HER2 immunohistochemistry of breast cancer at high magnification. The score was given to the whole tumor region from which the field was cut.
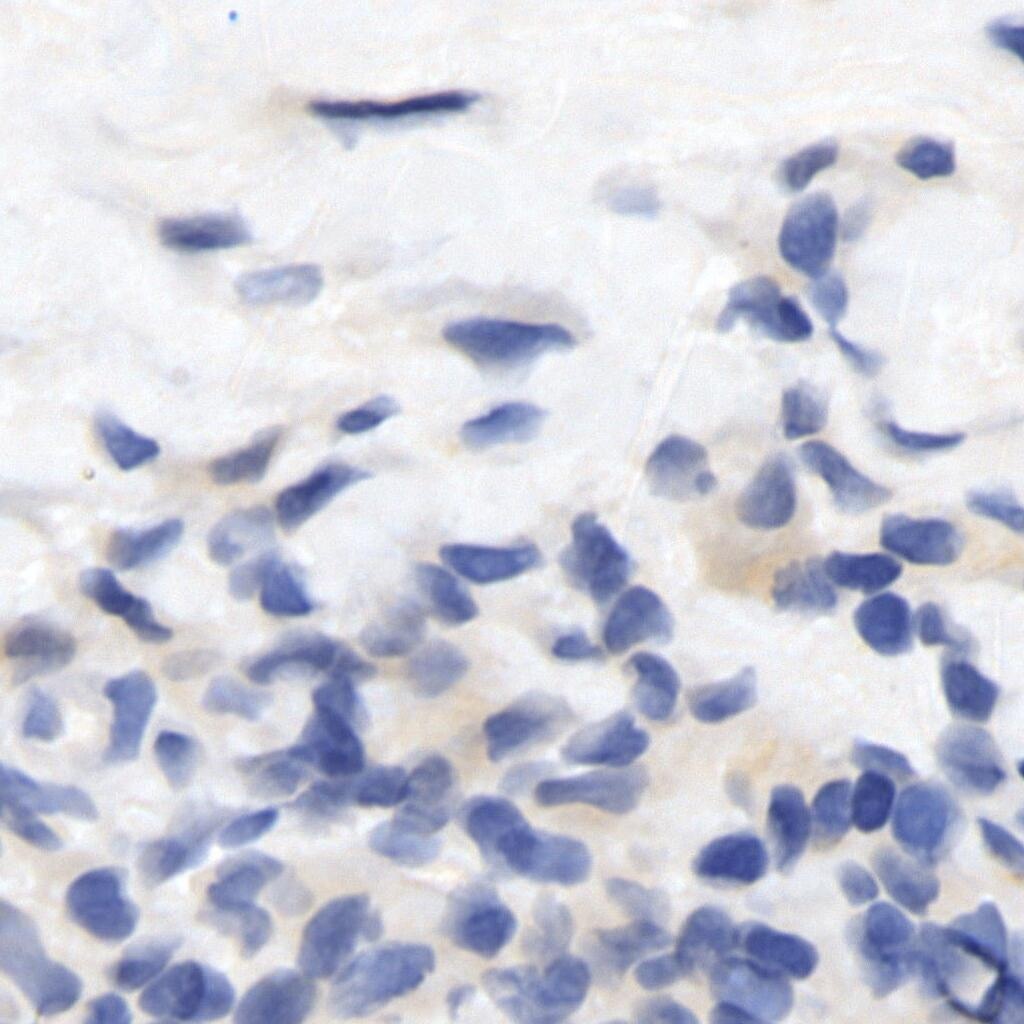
IHC score of the tumor region: 0, negative.